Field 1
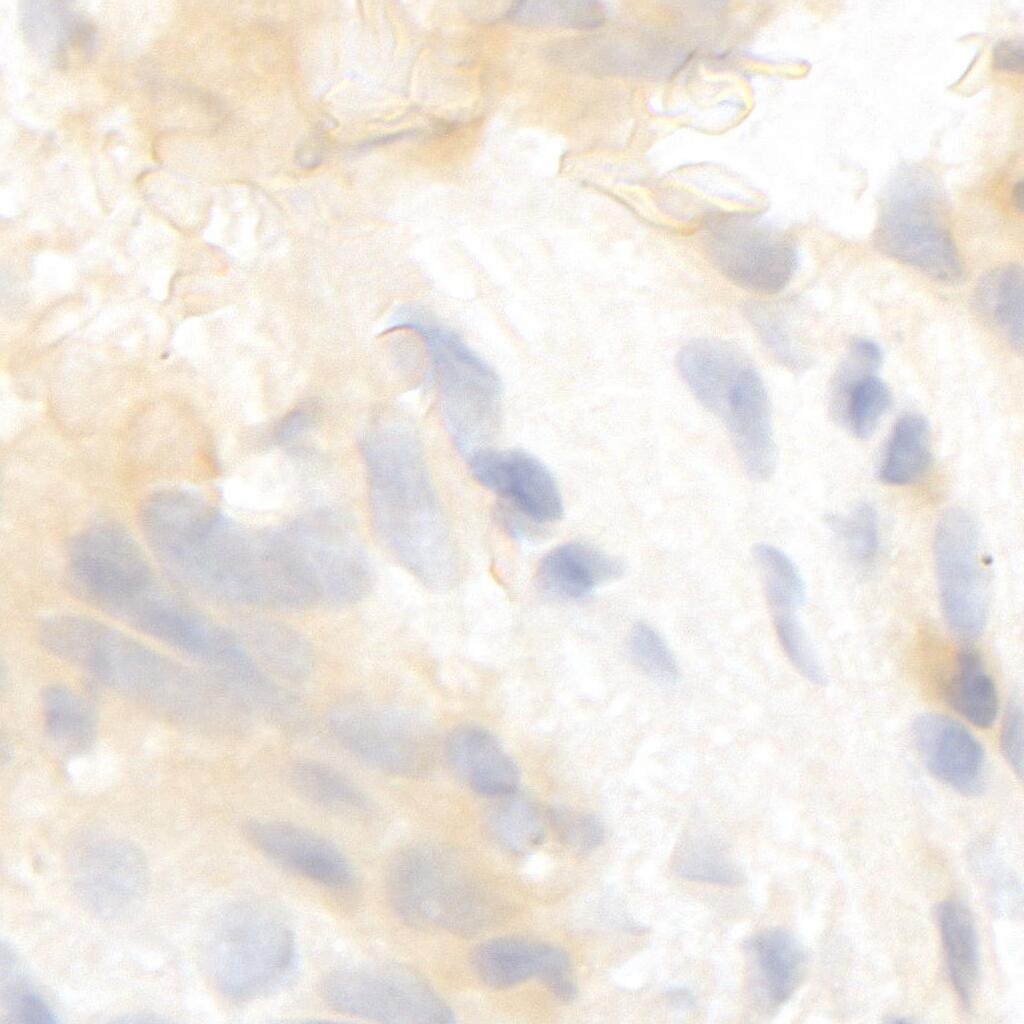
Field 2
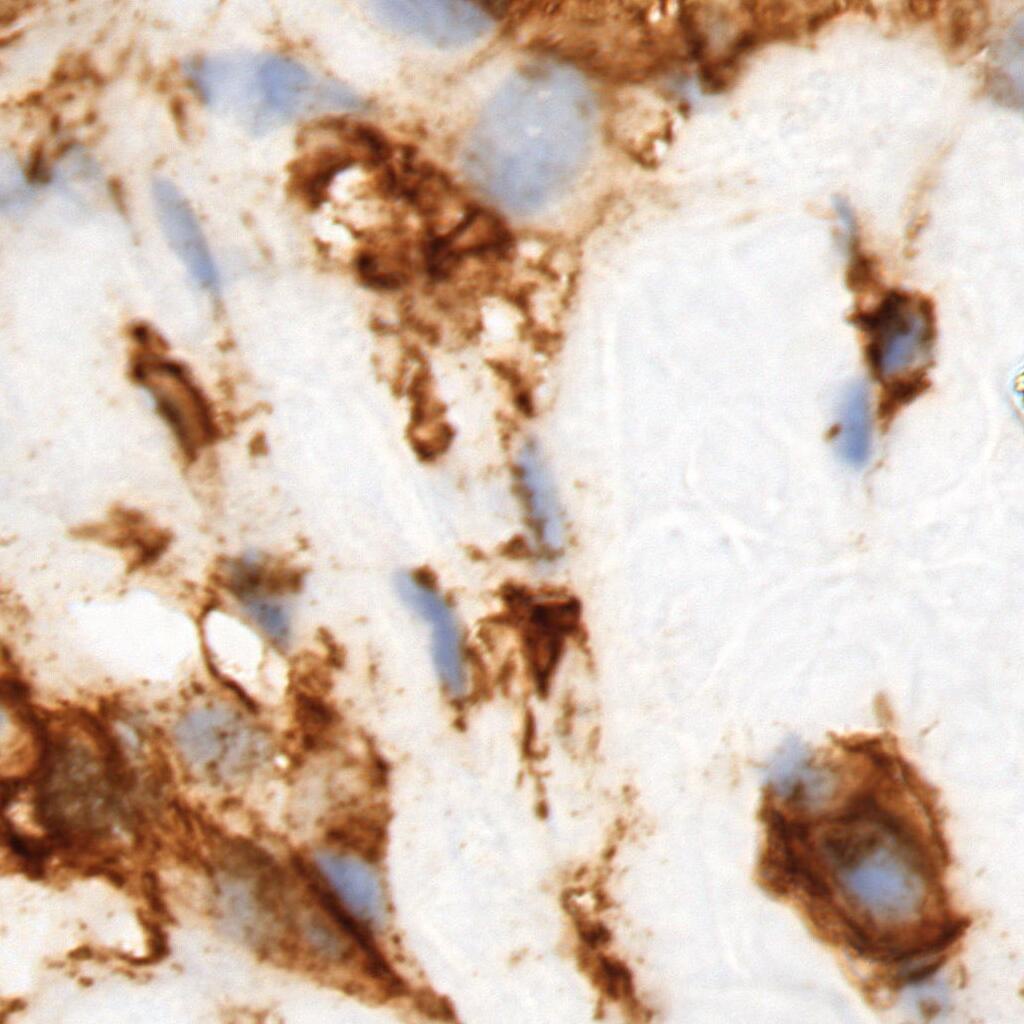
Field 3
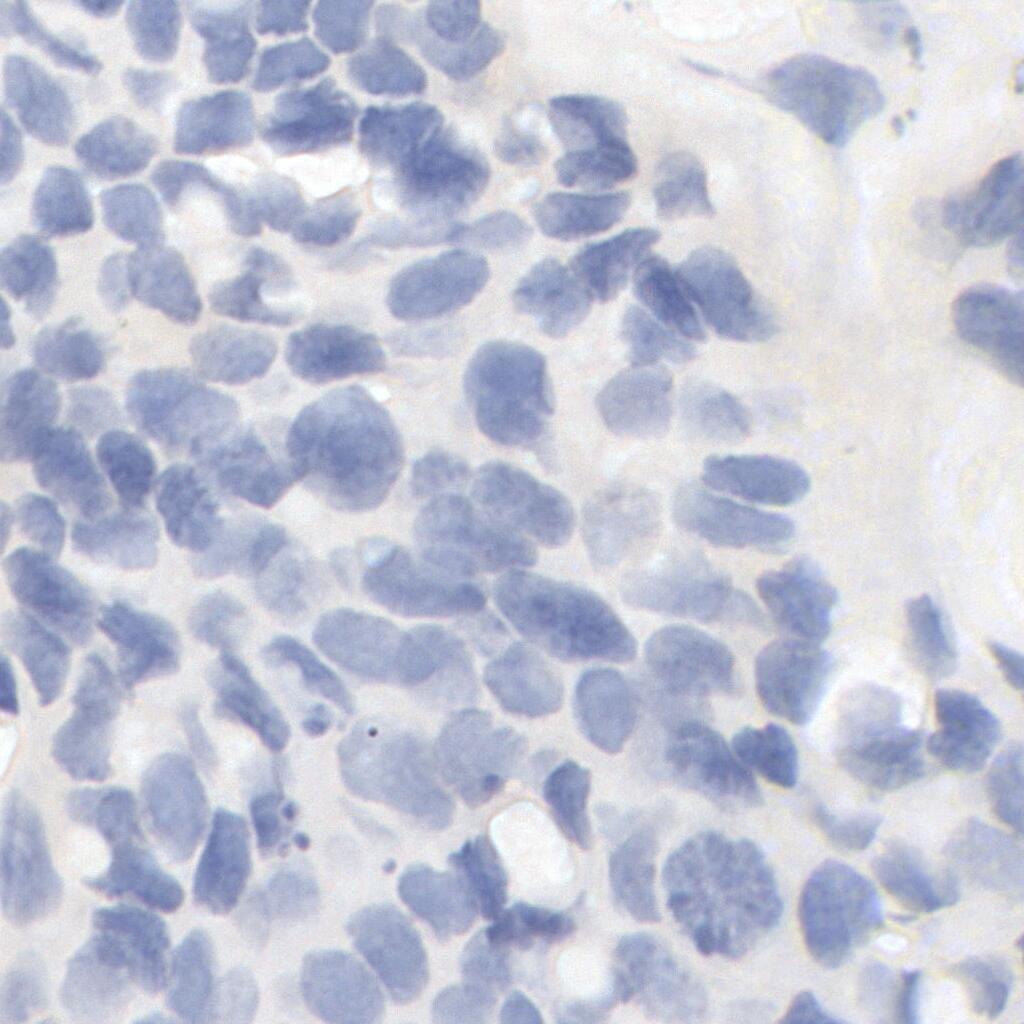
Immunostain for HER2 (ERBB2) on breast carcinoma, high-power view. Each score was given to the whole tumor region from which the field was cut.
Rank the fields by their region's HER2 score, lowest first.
Field 3 (0), Field 1 (1+), Field 2 (3+).
Field 1: negative.
Field 2: positive.
Field 3: negative.